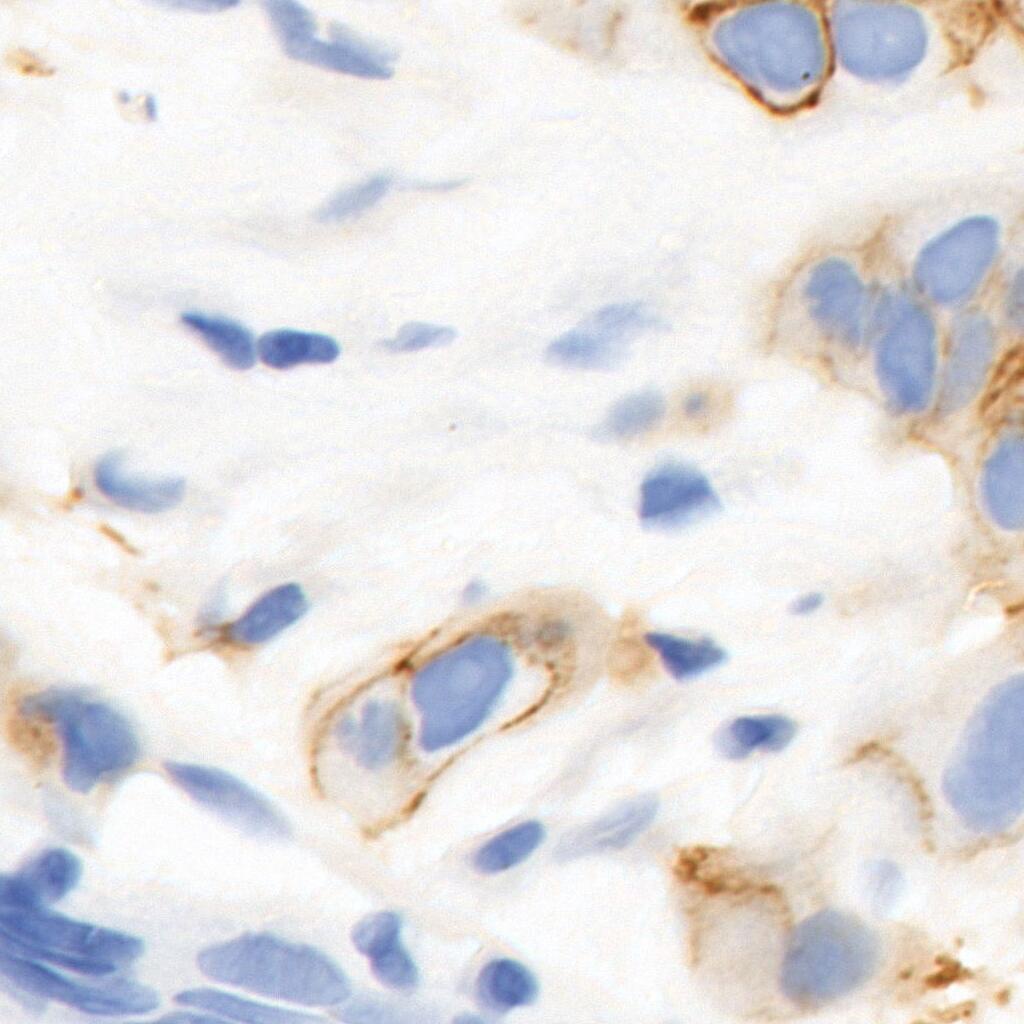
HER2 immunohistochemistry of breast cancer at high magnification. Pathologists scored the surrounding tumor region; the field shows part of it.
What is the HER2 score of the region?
The region scores 1+, which is negative.